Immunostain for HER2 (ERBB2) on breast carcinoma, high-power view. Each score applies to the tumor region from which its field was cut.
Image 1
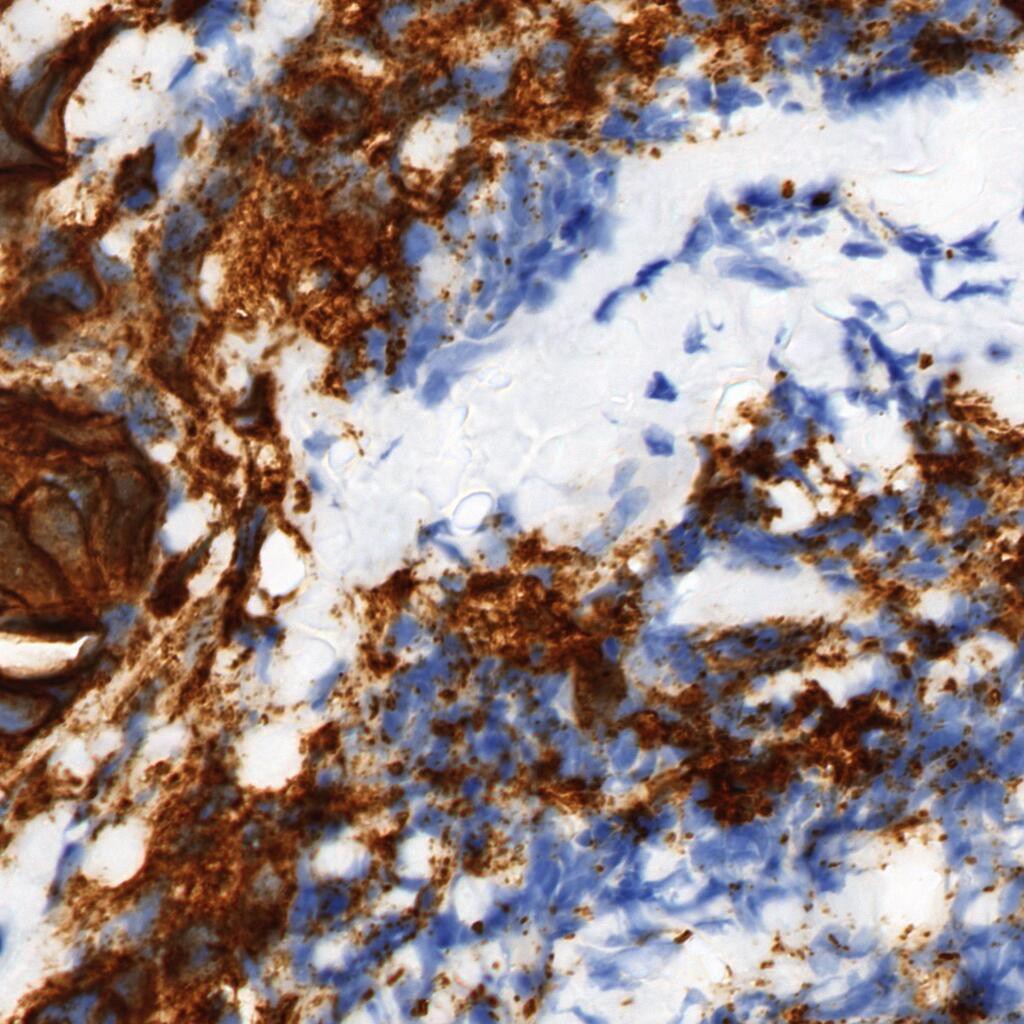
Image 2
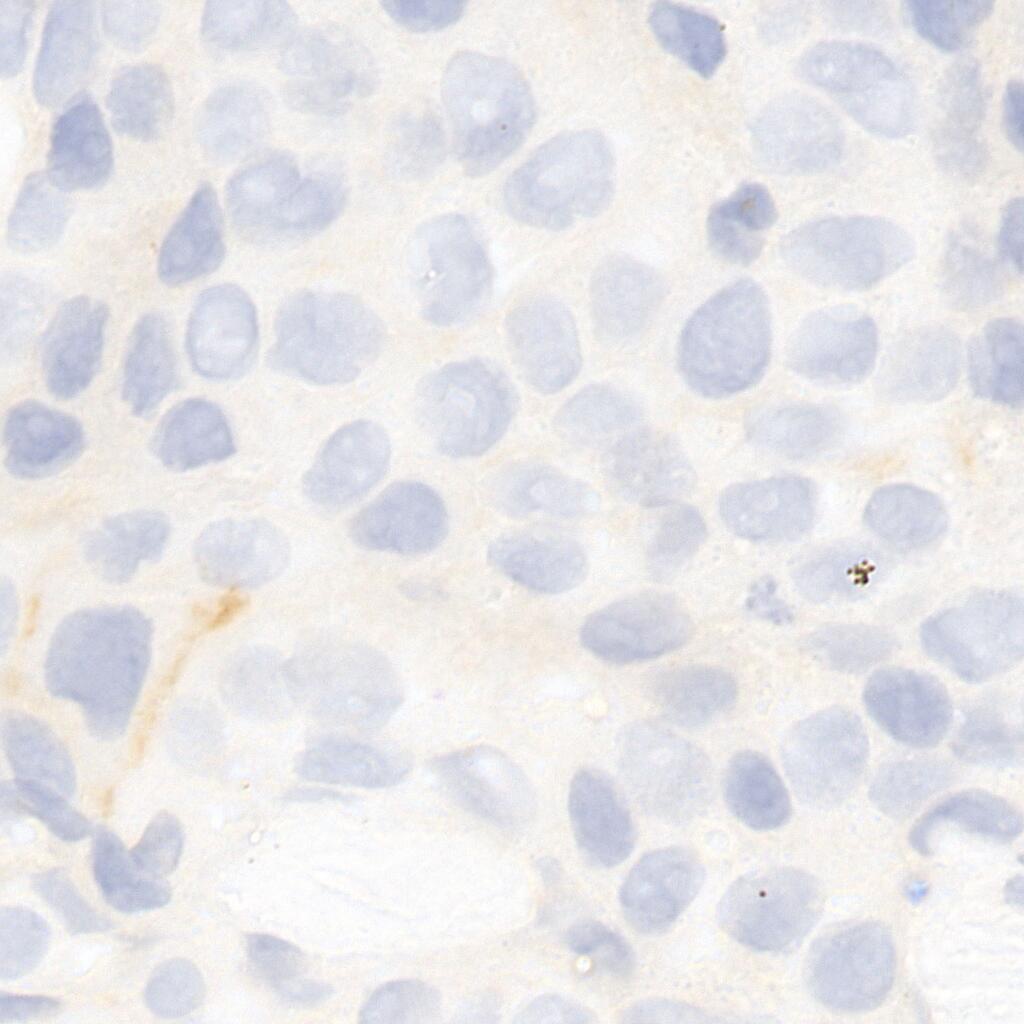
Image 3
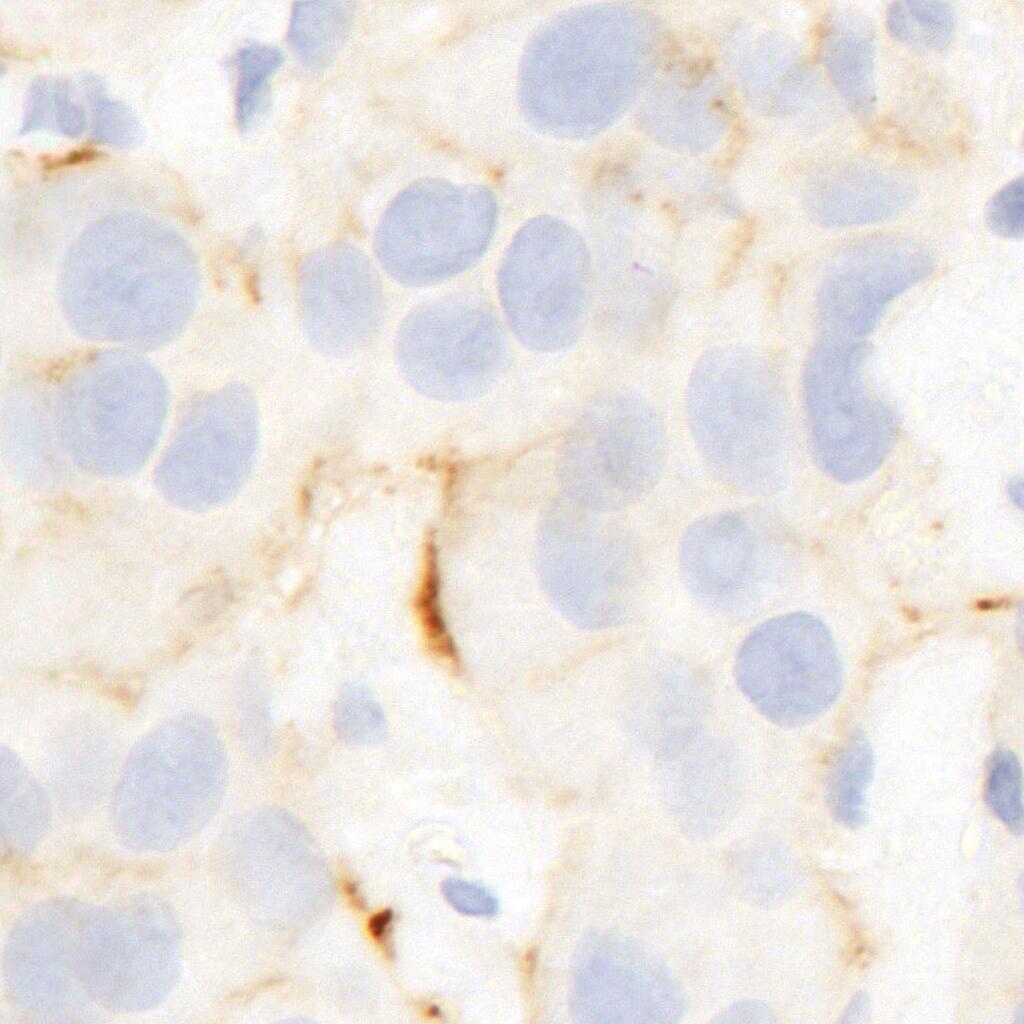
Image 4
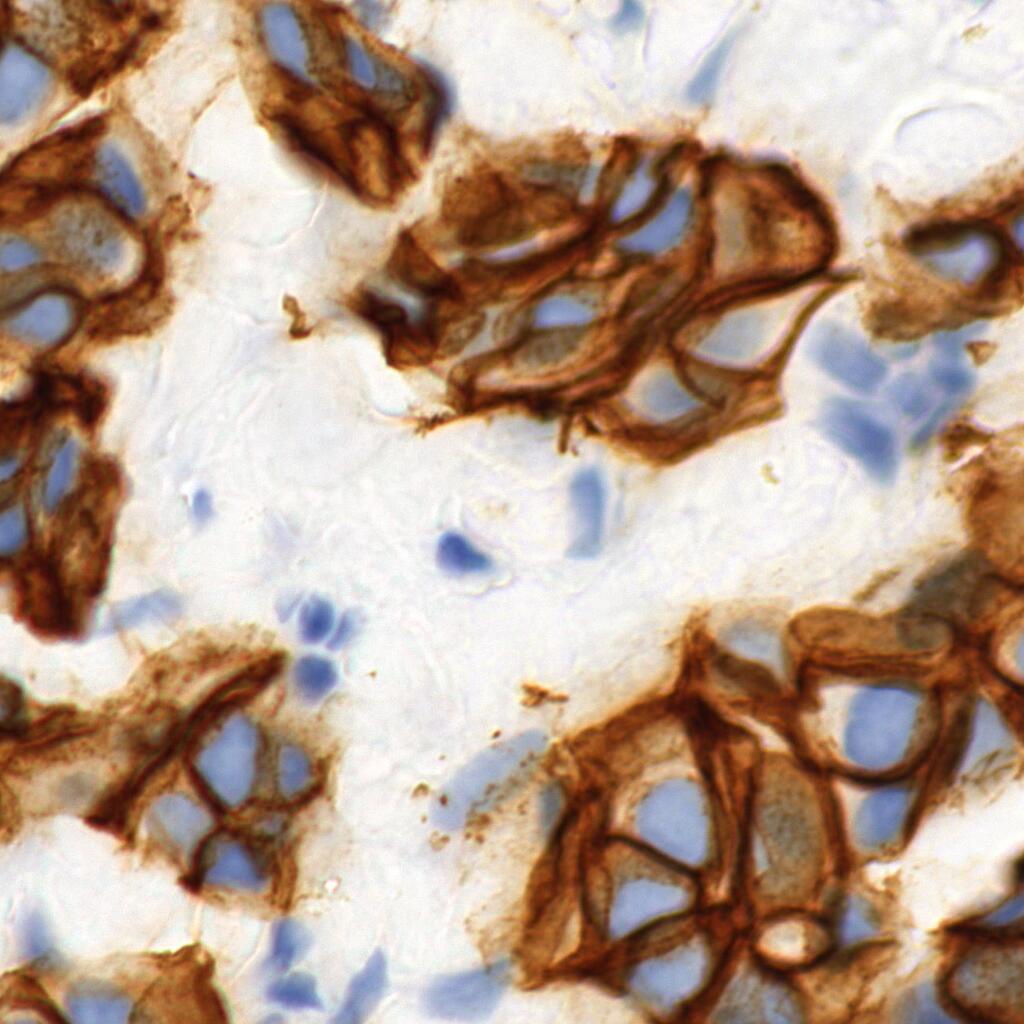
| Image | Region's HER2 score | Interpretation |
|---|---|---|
| 1 | 3+ | positive |
| 2 | 0 | negative |
| 3 | 1+ | negative |
| 4 | 3+ | positive |